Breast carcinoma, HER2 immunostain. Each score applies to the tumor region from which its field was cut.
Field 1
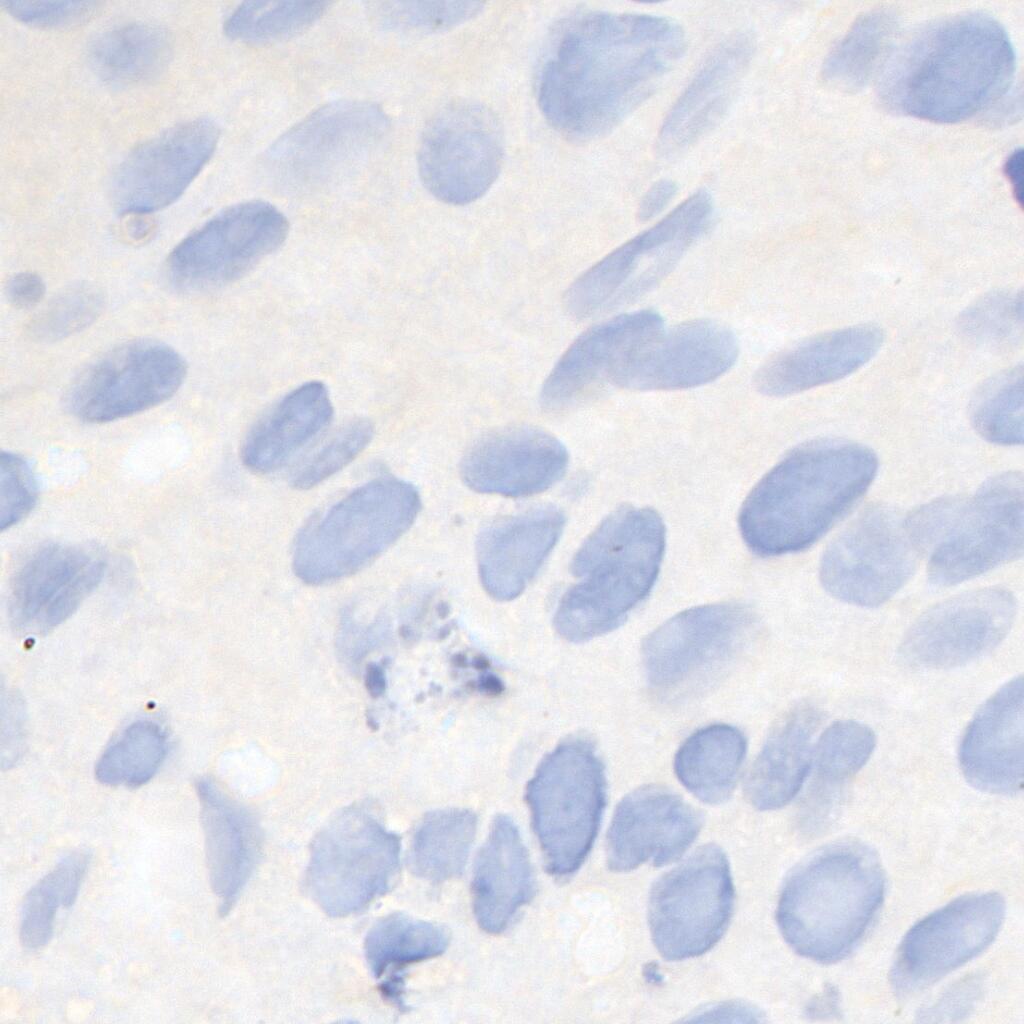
{"region_her2_ihc_score": "0", "interpretation": "negative"}
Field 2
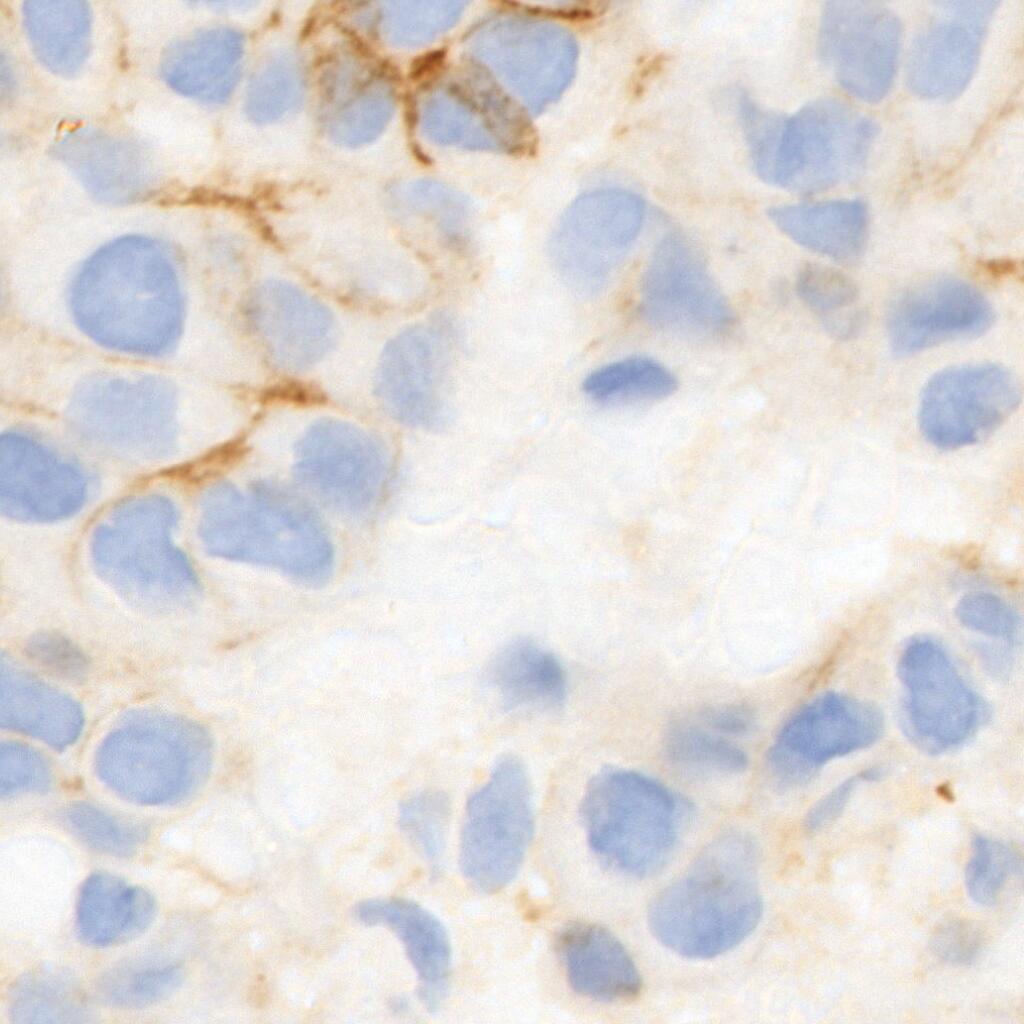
{"region_her2_ihc_score": "1+", "interpretation": "negative"}